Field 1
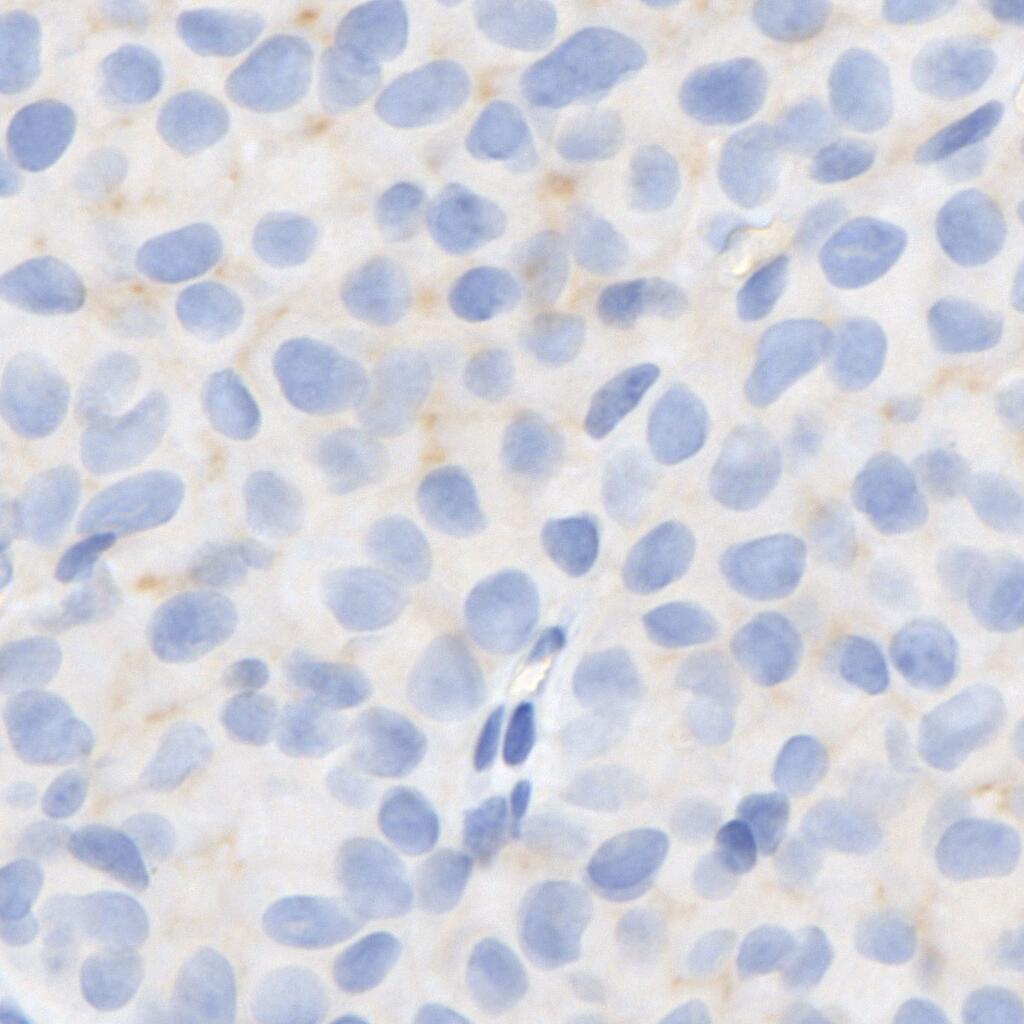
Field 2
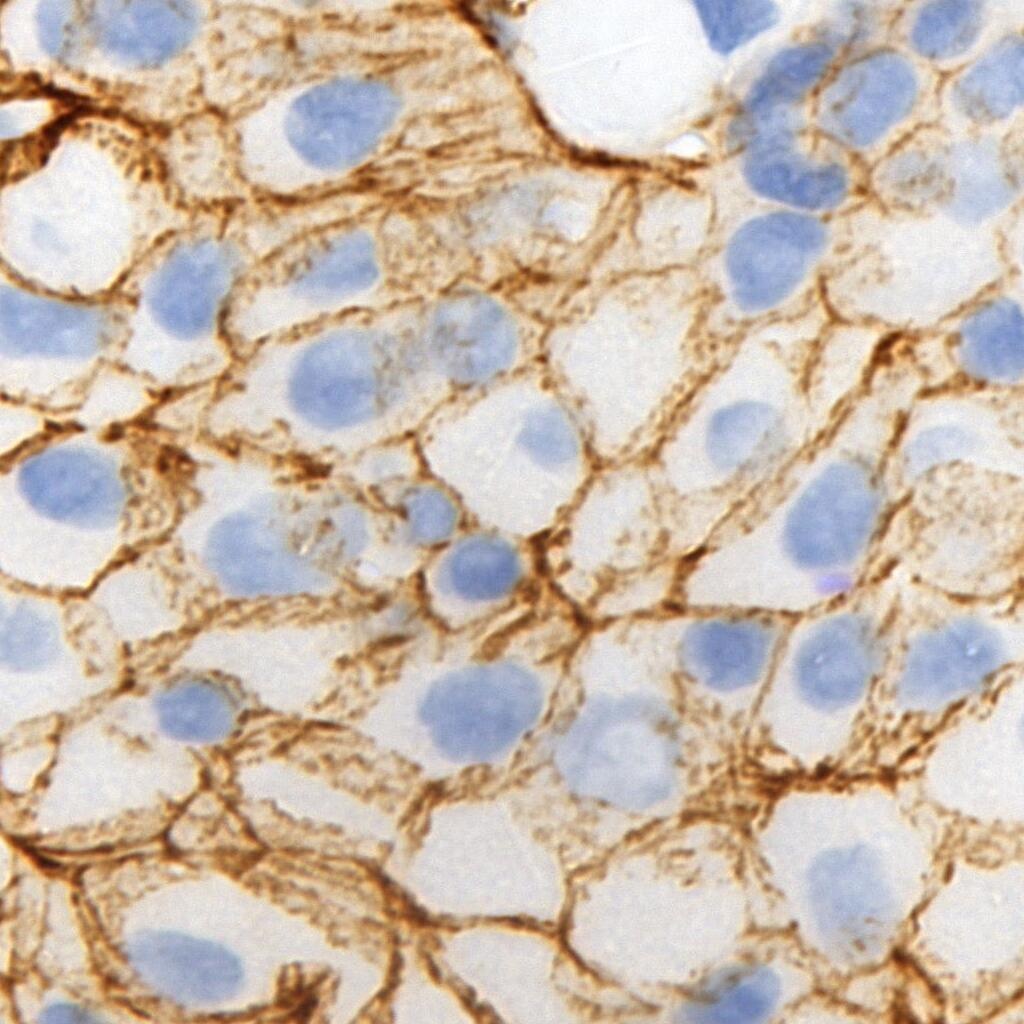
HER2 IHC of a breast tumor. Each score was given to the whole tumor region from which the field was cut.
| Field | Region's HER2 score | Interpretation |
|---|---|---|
| 1 | 0 | negative |
| 2 | 2+ | equivocal |